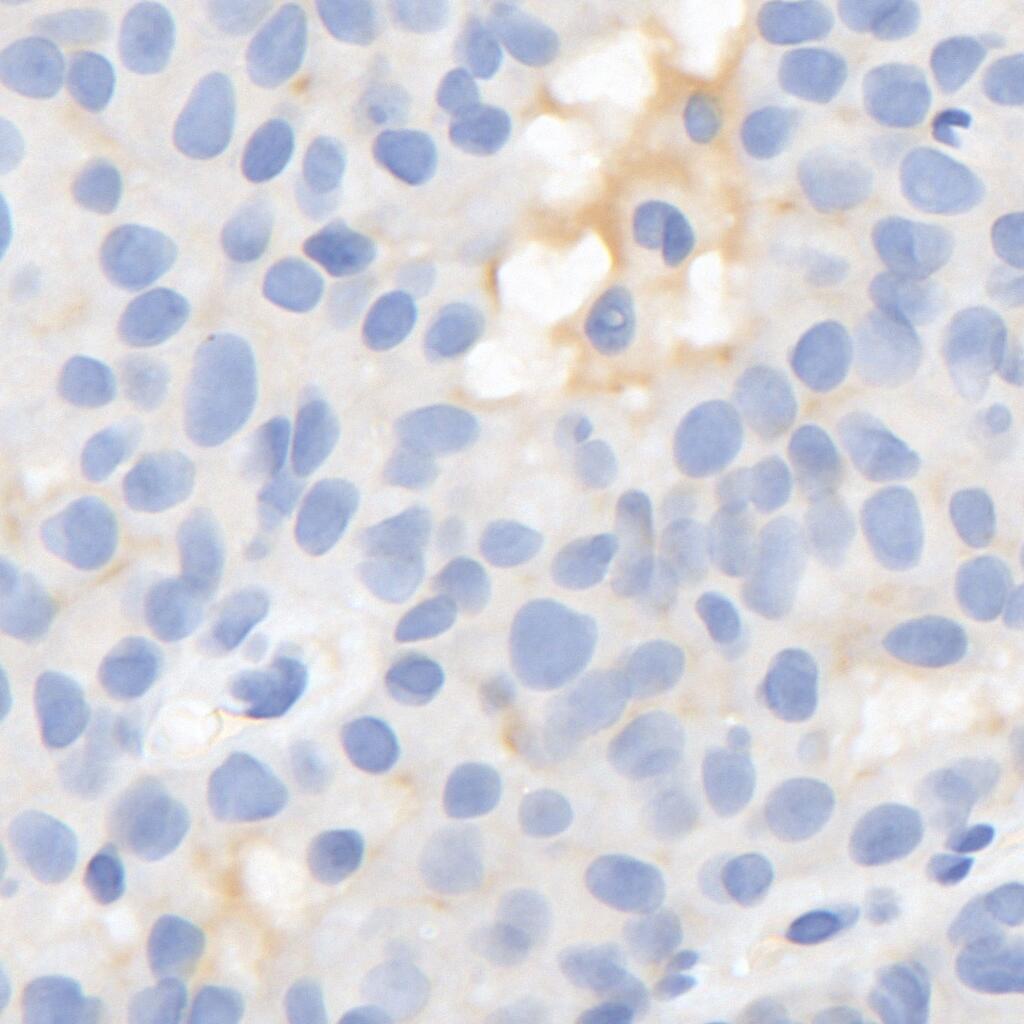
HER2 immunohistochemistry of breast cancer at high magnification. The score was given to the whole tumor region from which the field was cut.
Region's HER2 IHC score: 0
Interpretation: negative